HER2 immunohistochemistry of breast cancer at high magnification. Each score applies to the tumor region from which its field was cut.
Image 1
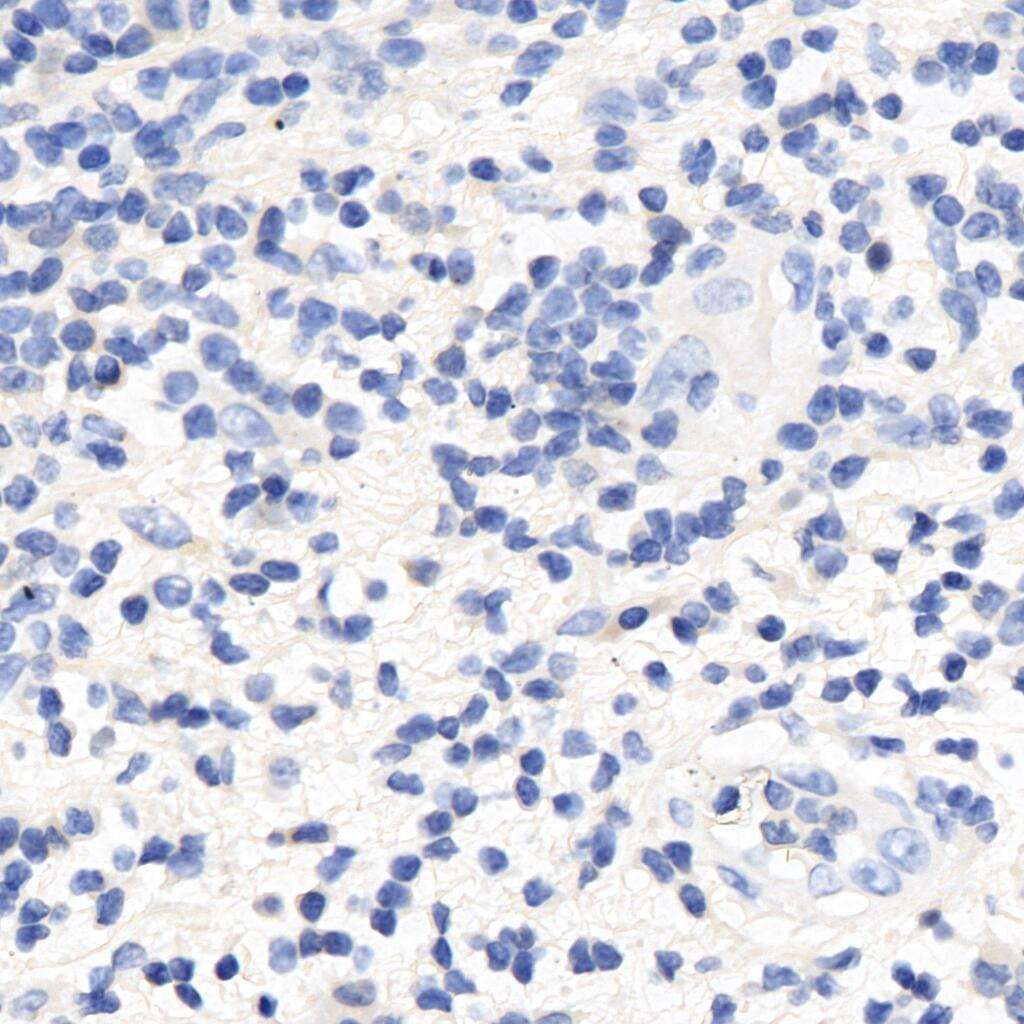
HER2 score of the region: 0 (negative).
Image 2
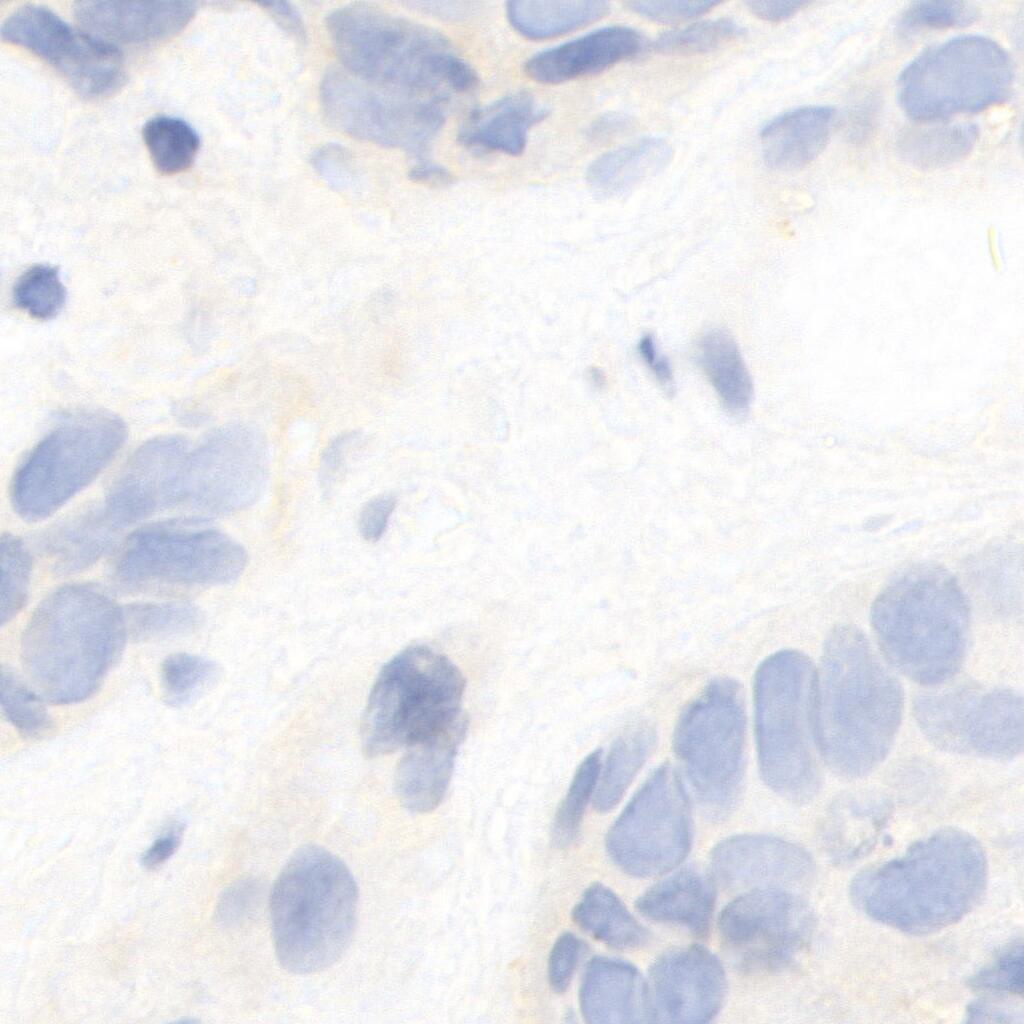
Region's HER2 IHC score: 0, negative.
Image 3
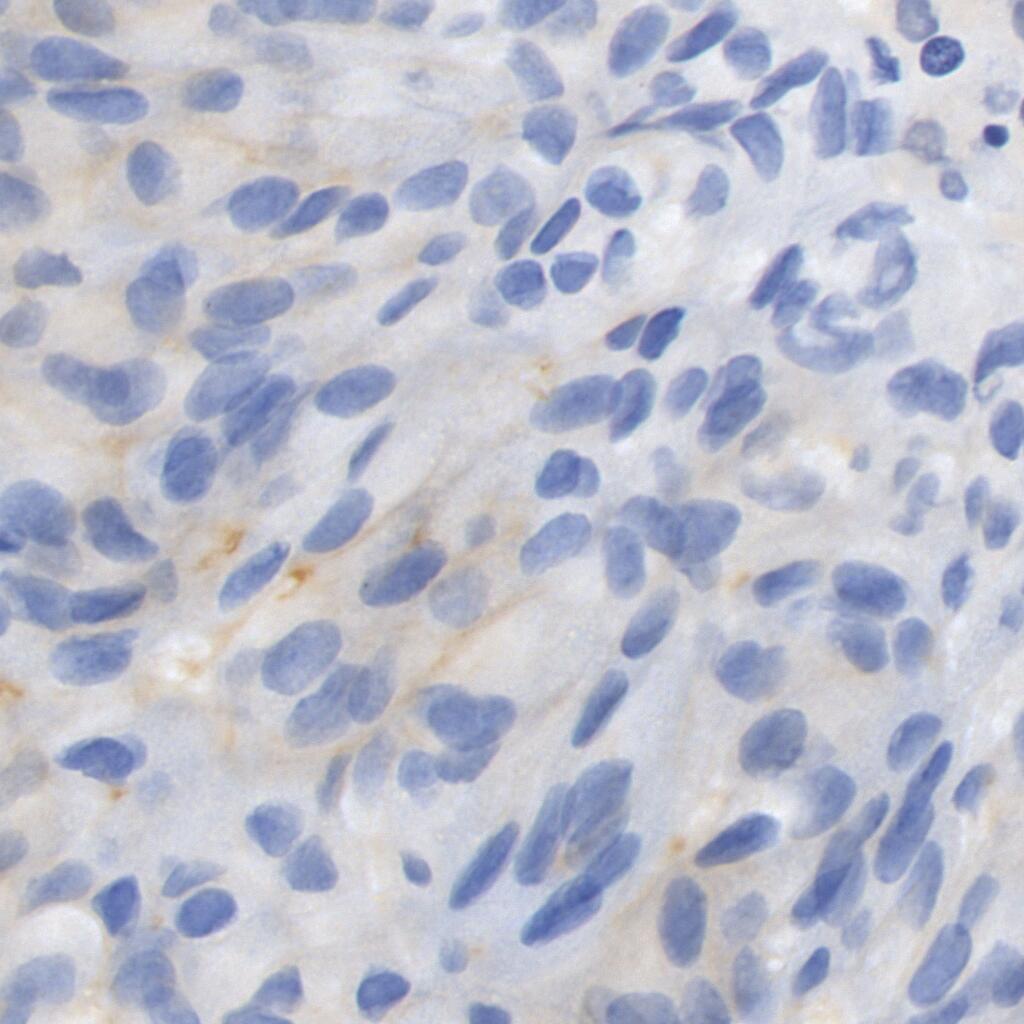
HER2 score of the region: 0, negative.